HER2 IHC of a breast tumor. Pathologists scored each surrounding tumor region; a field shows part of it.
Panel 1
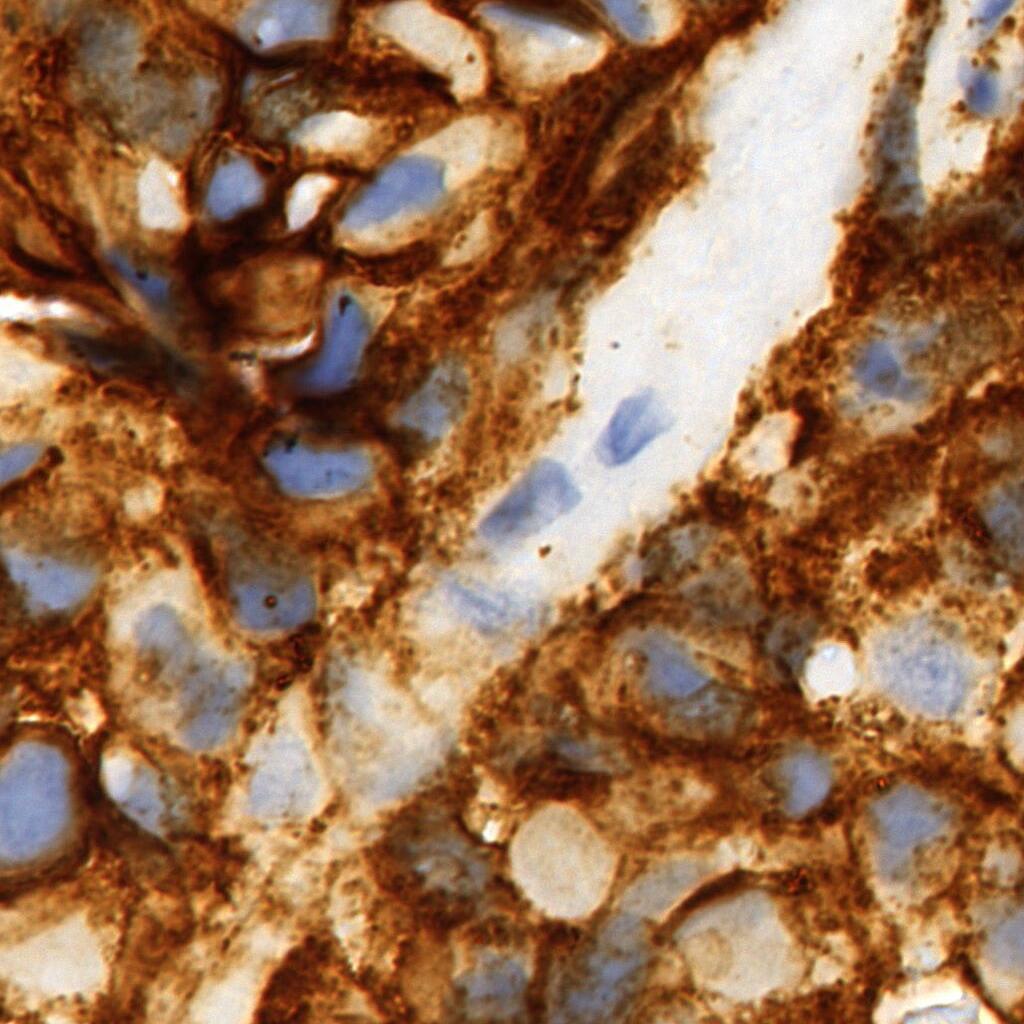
The region is positive for HER2 by immunohistochemistry (score 3+).
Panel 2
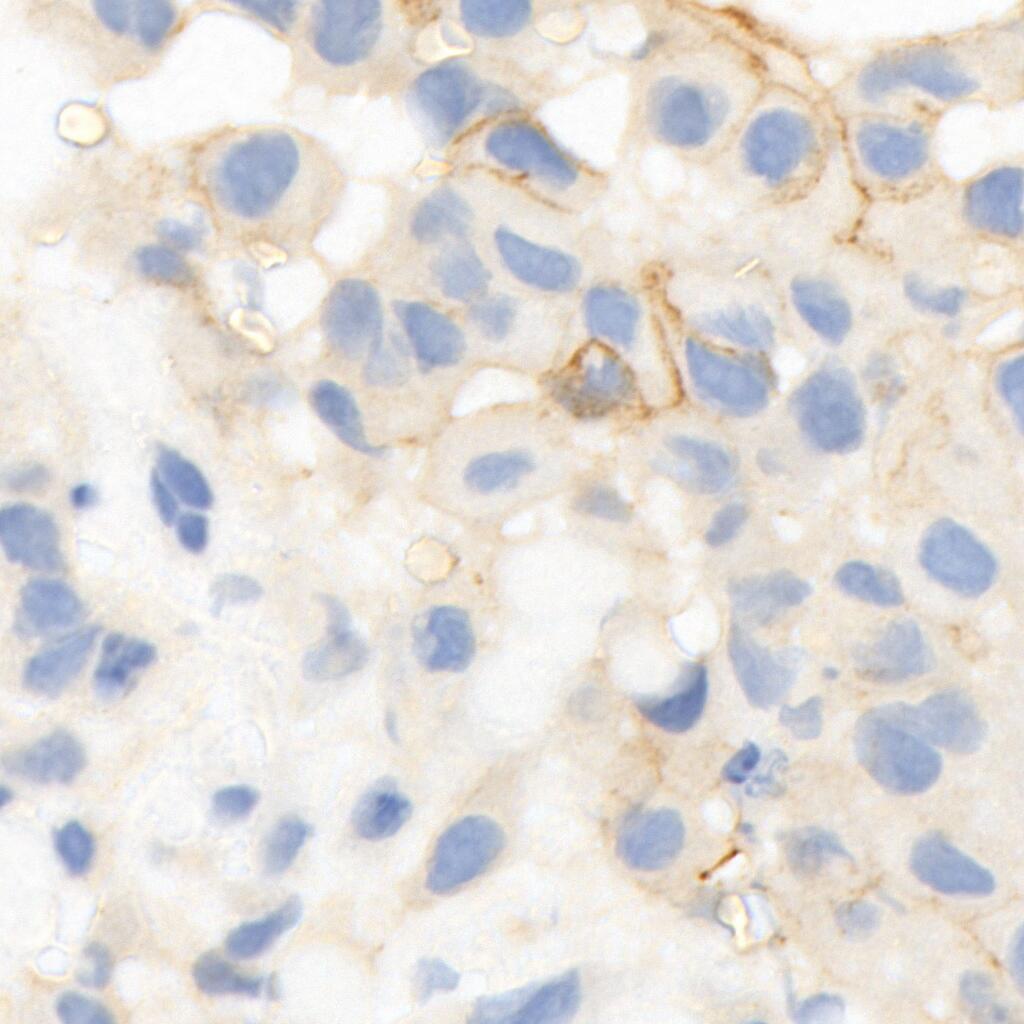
The region is negative for HER2 by immunohistochemistry (score 1+).